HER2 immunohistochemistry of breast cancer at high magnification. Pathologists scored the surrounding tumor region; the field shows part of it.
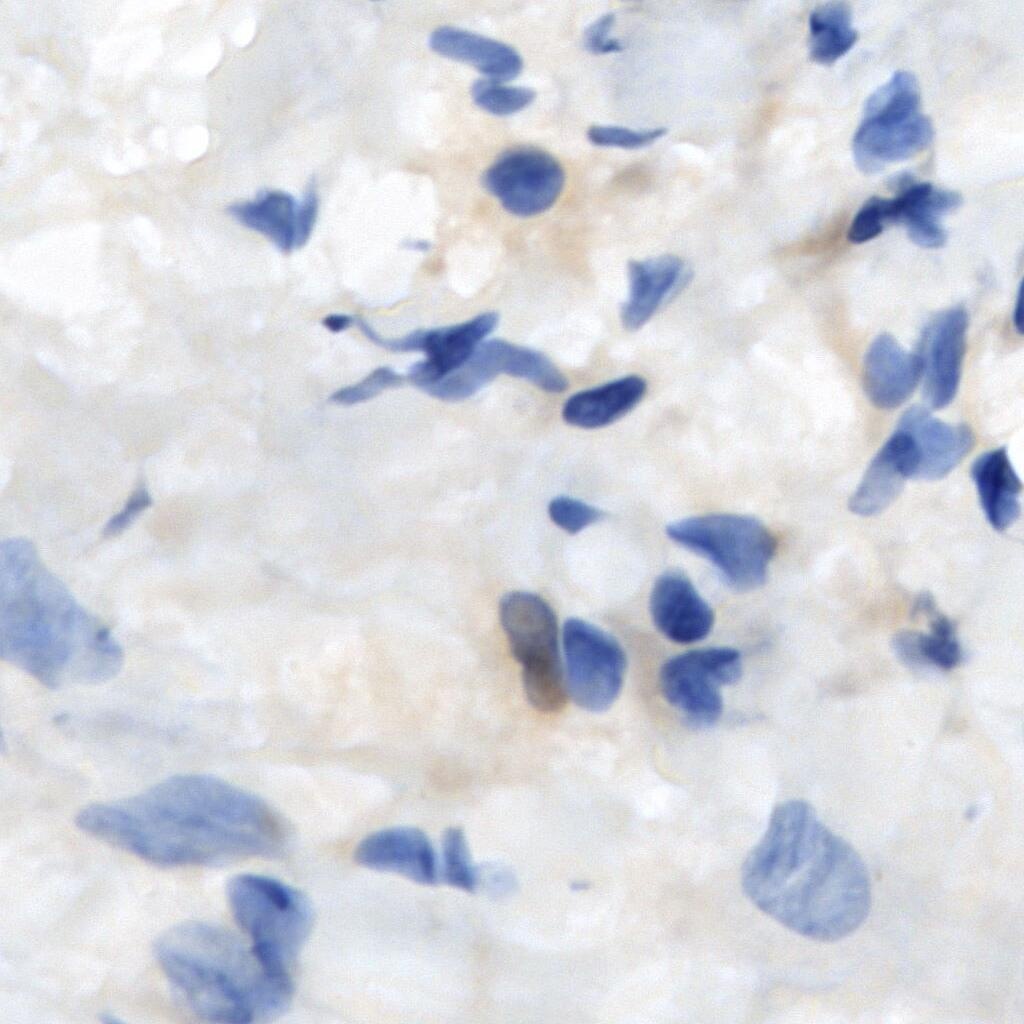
IHC score of the tumor region: 0, negative. A patient's HER2 score is read over the whole tumor, not one field.